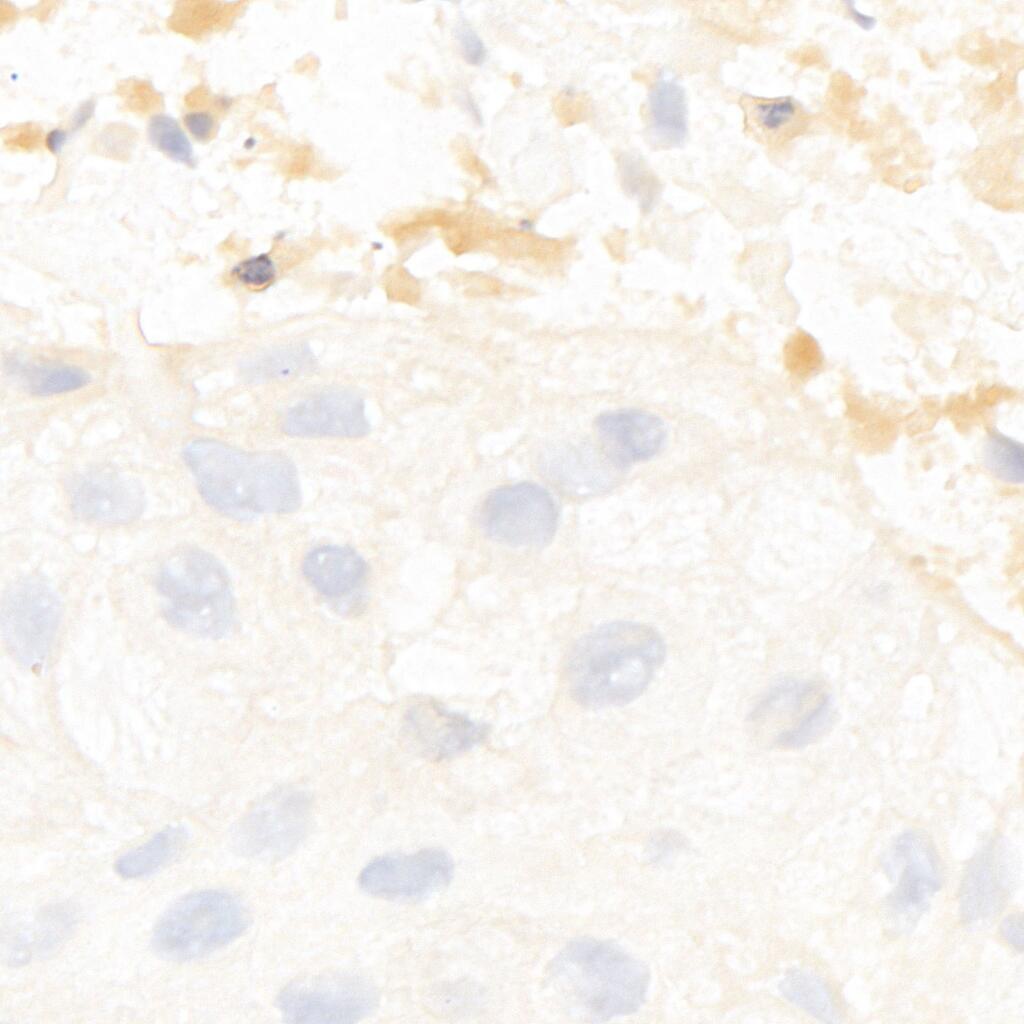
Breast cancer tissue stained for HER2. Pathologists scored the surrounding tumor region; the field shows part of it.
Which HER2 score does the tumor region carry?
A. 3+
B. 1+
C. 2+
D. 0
D. 0